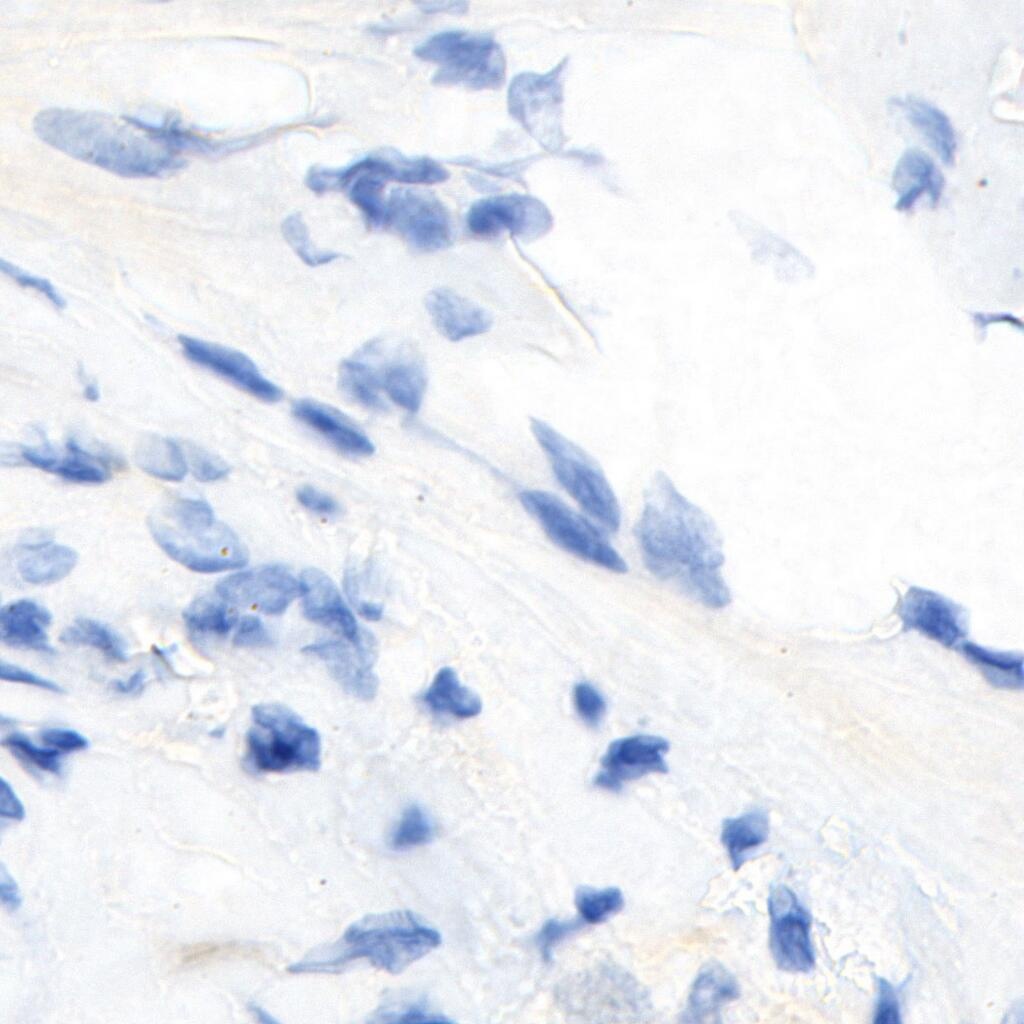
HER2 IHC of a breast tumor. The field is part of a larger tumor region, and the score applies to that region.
IHC score of the tumor region: 0
Interpretation: negative